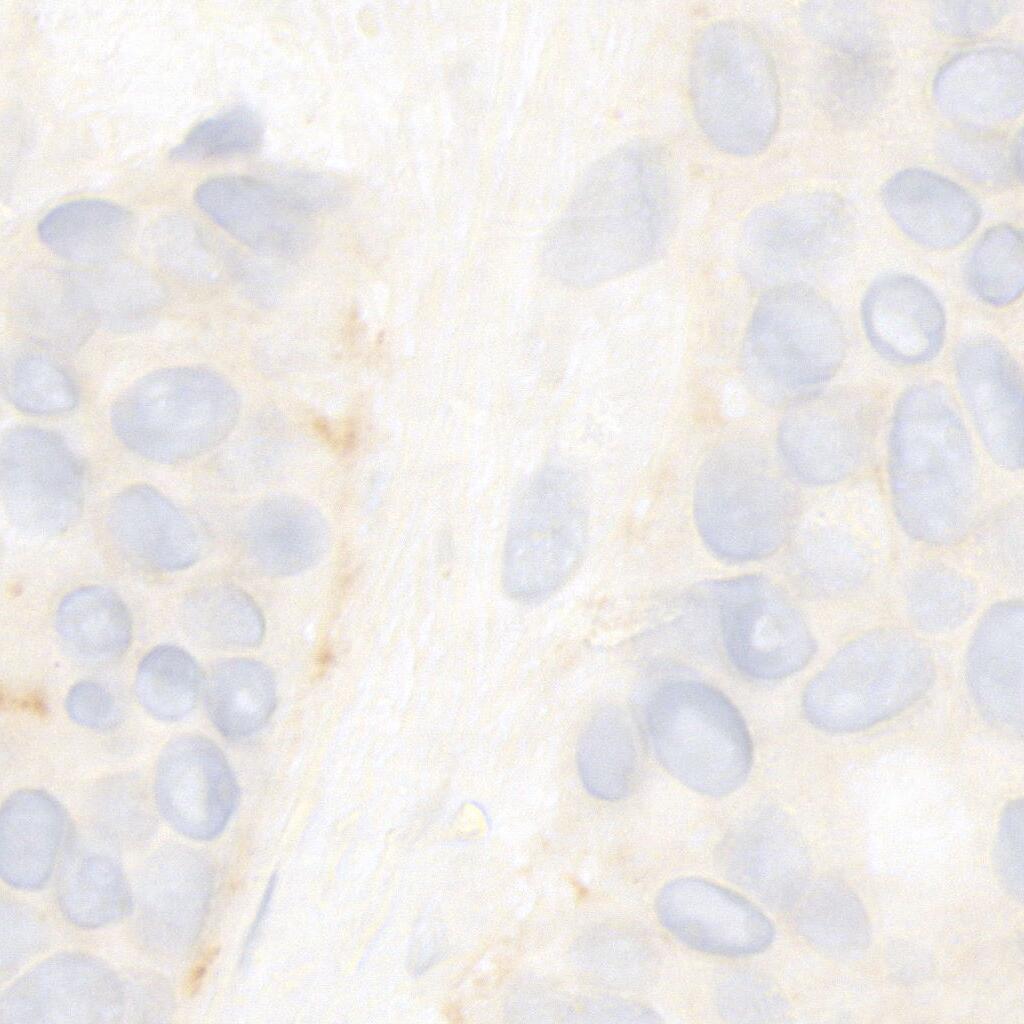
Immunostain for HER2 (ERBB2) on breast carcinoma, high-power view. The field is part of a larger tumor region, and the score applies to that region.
HER2 score of the region: 0 (negative). One field does not decide a patient's score, which is read over all tumor cells in the specimen.